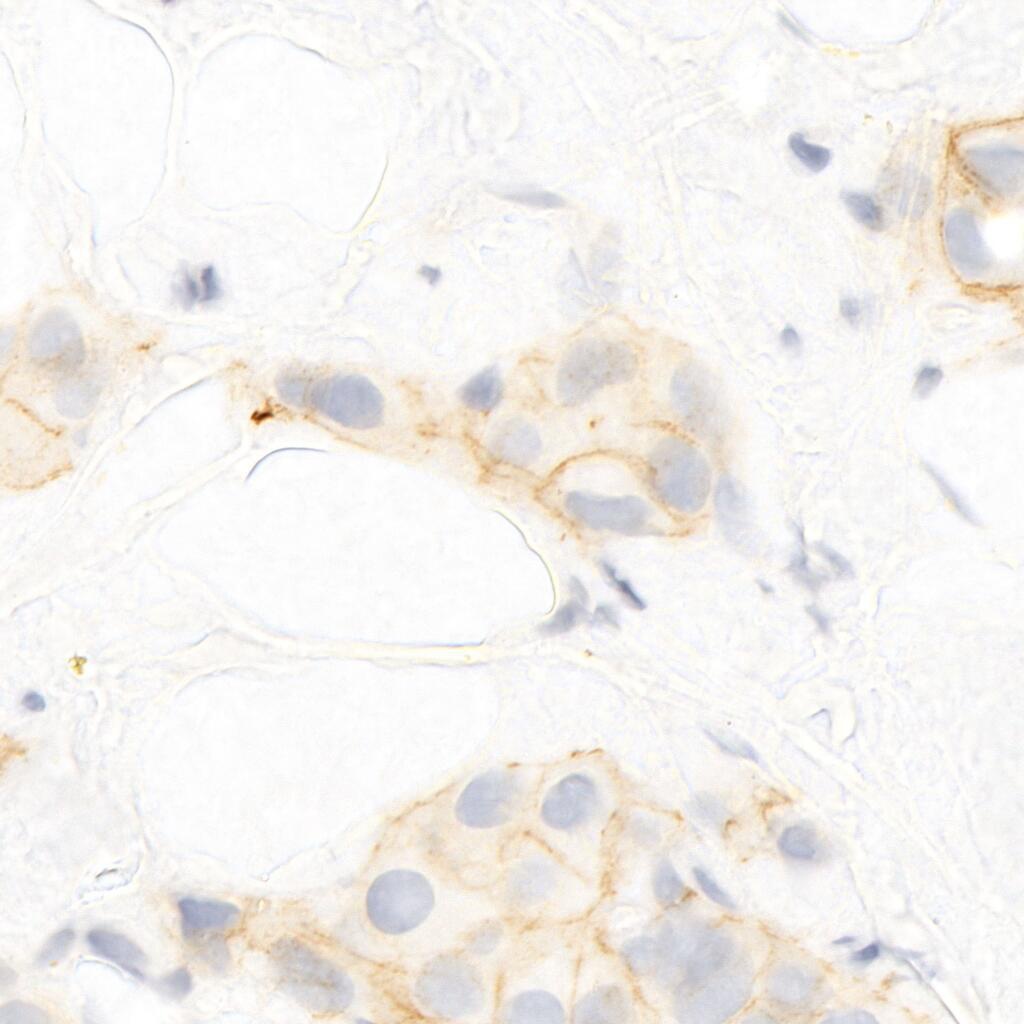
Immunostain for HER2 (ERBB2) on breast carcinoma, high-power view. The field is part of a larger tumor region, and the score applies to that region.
The region scores 1+, which is negative.